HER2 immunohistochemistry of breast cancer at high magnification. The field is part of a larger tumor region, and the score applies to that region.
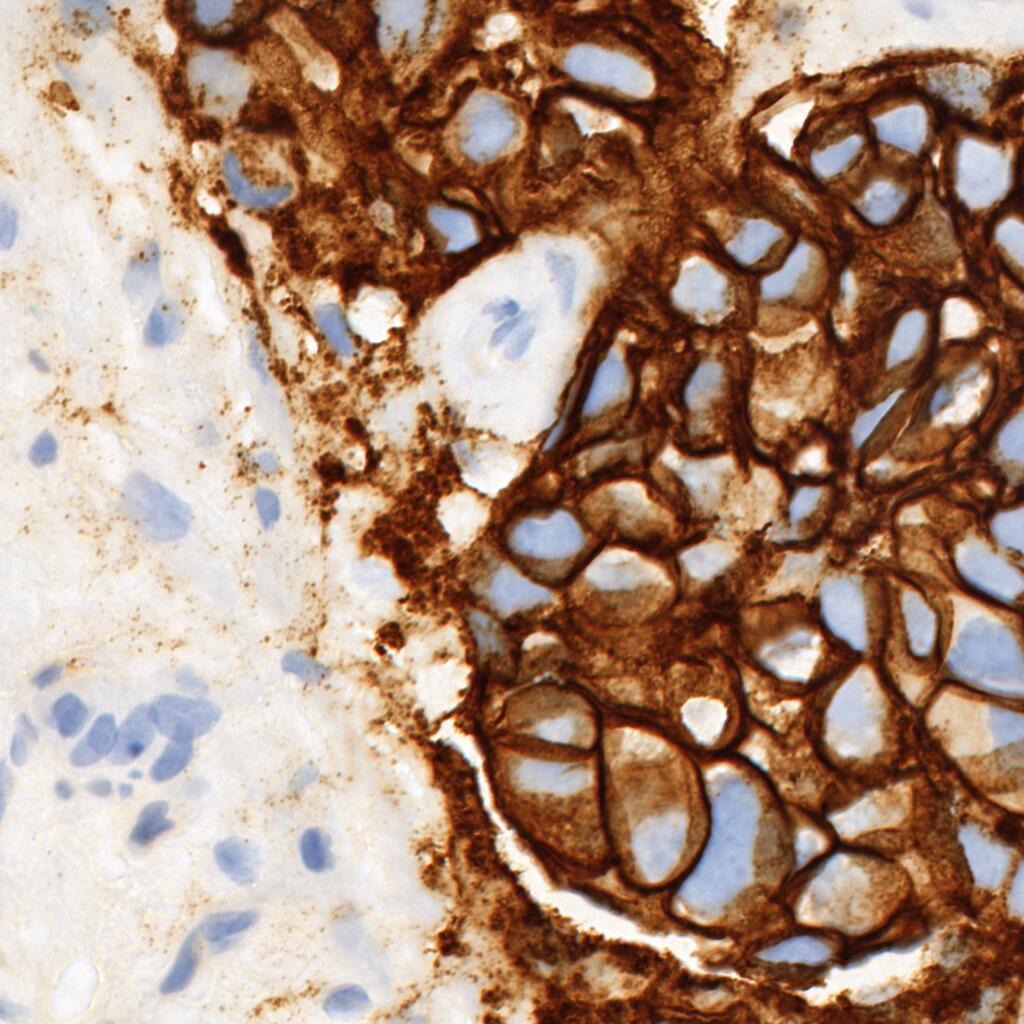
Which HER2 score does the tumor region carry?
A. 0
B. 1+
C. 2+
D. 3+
D. 3+